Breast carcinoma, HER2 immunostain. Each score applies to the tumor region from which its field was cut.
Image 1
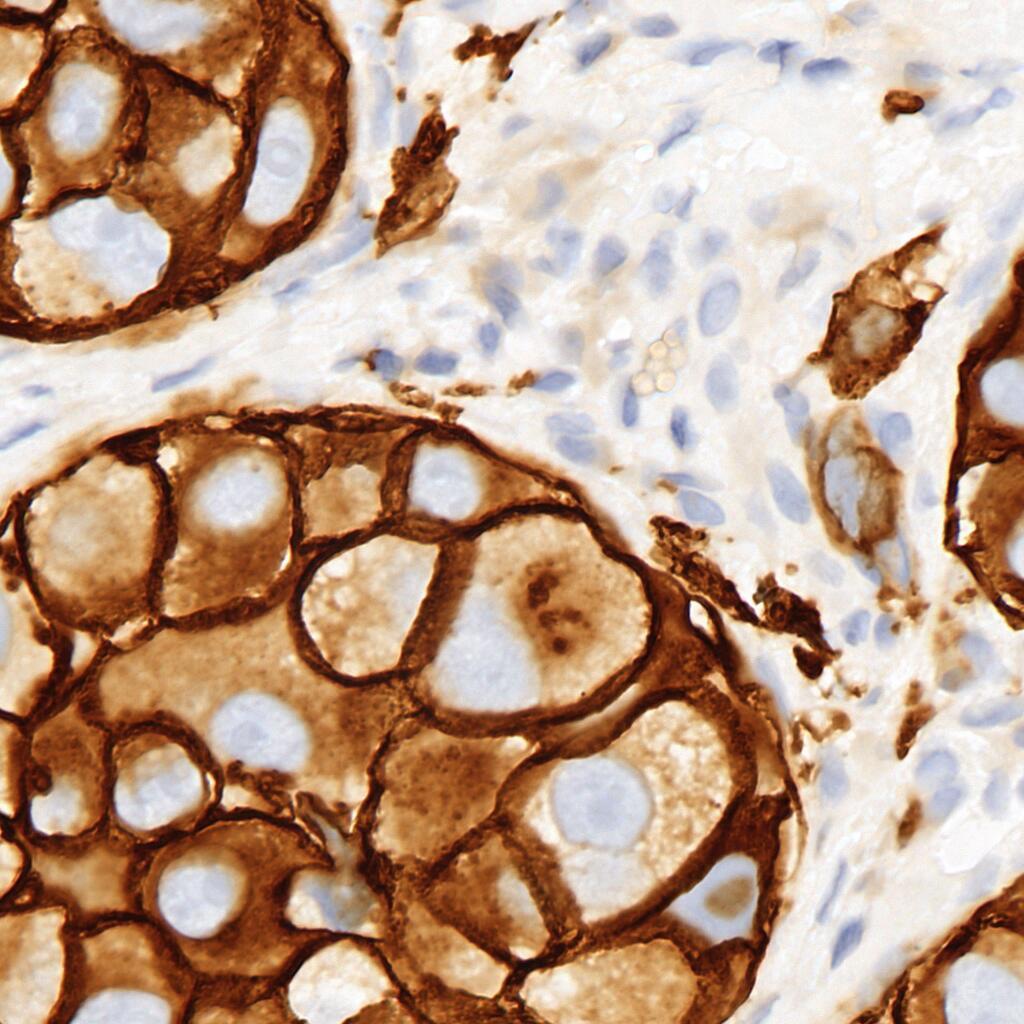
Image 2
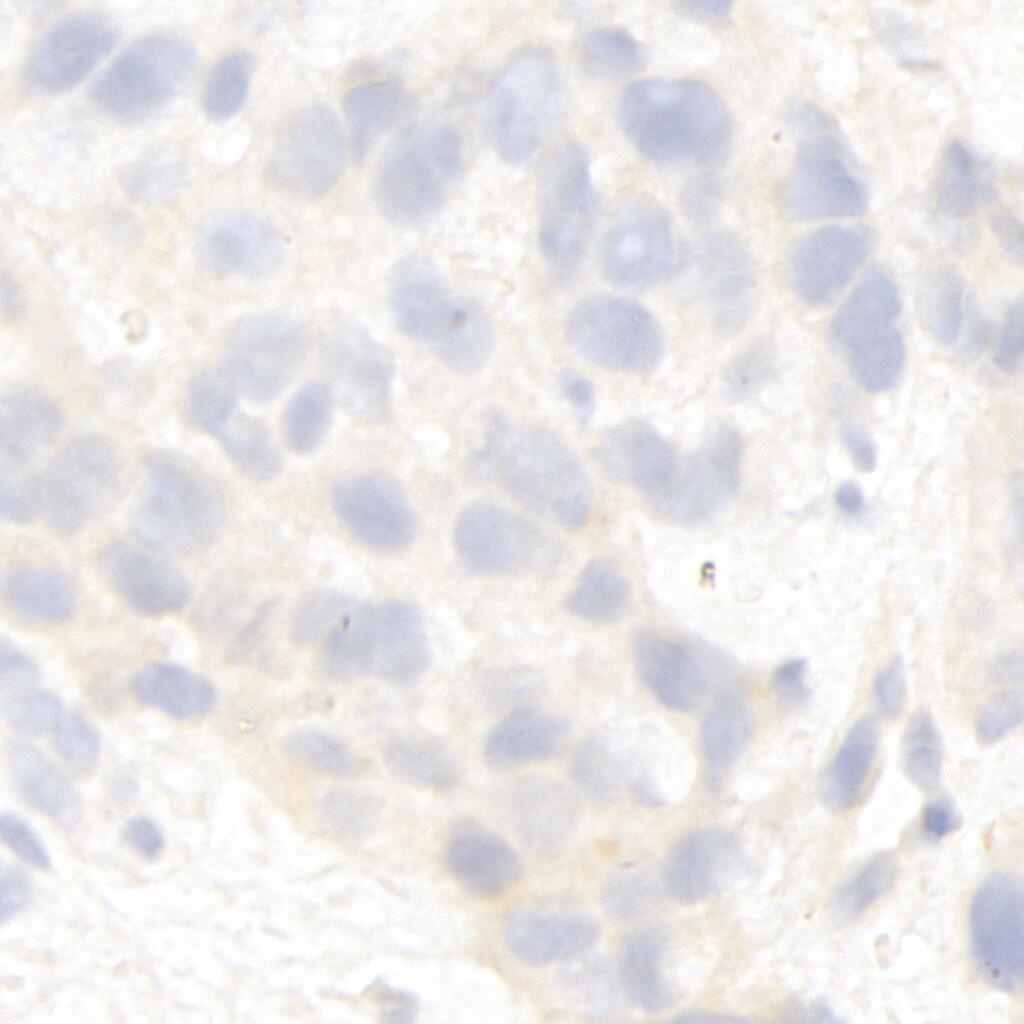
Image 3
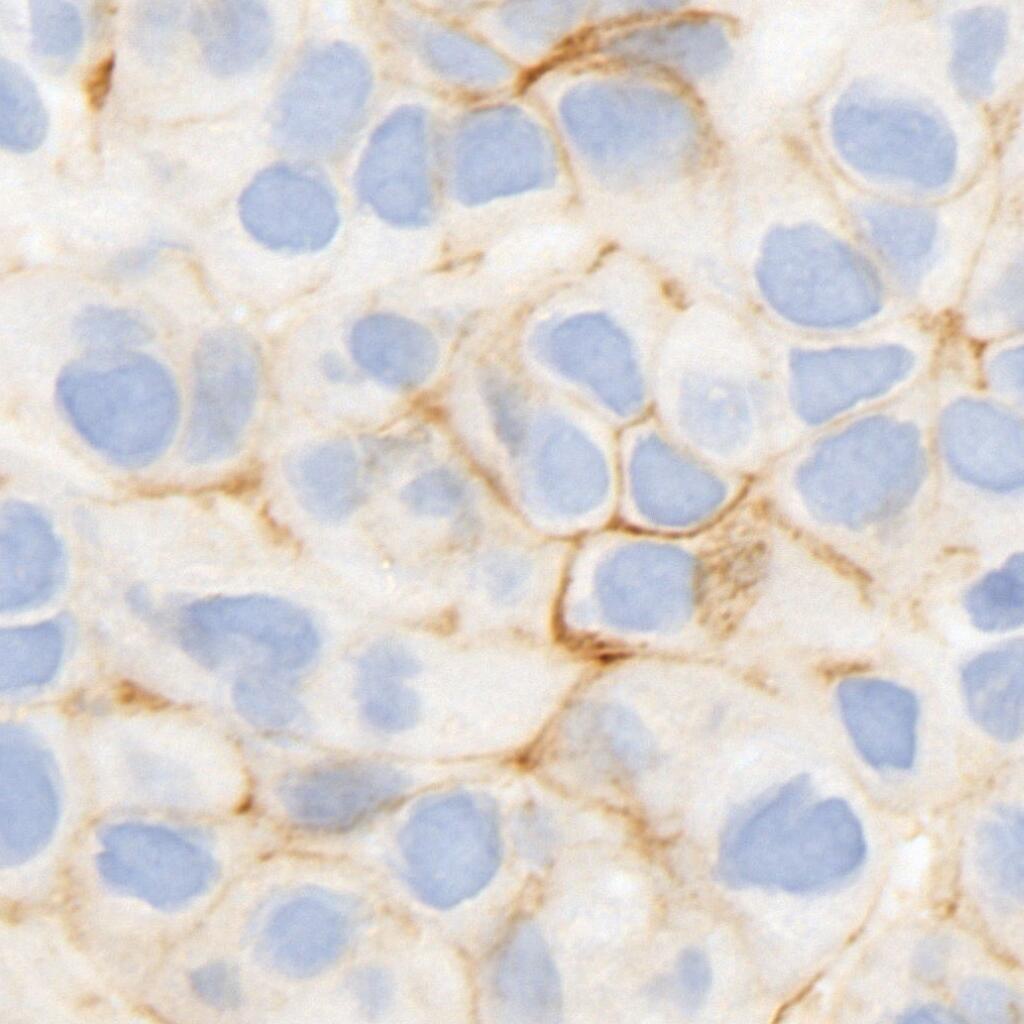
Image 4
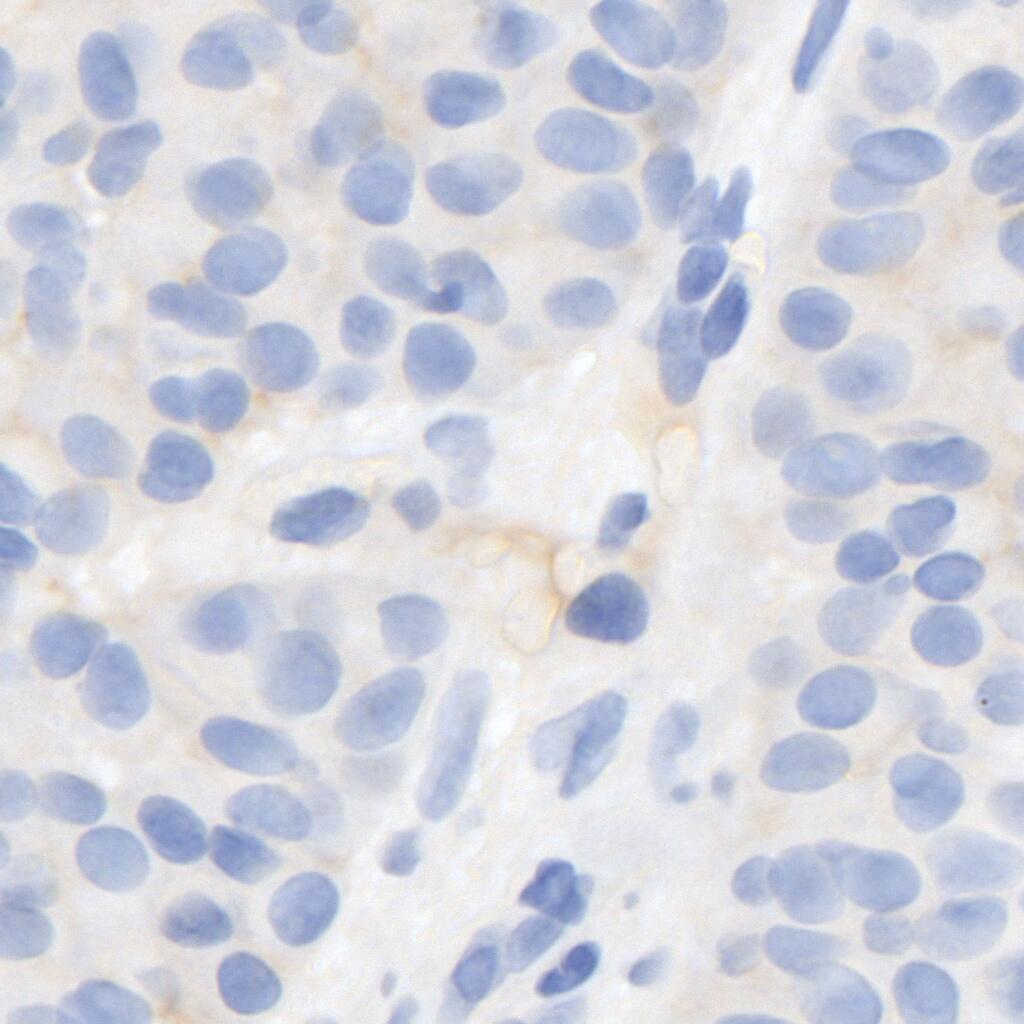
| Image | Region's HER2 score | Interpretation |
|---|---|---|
| 1 | 3+ | positive |
| 2 | 0 | negative |
| 3 | 1+ | negative |
| 4 | 0 | negative |